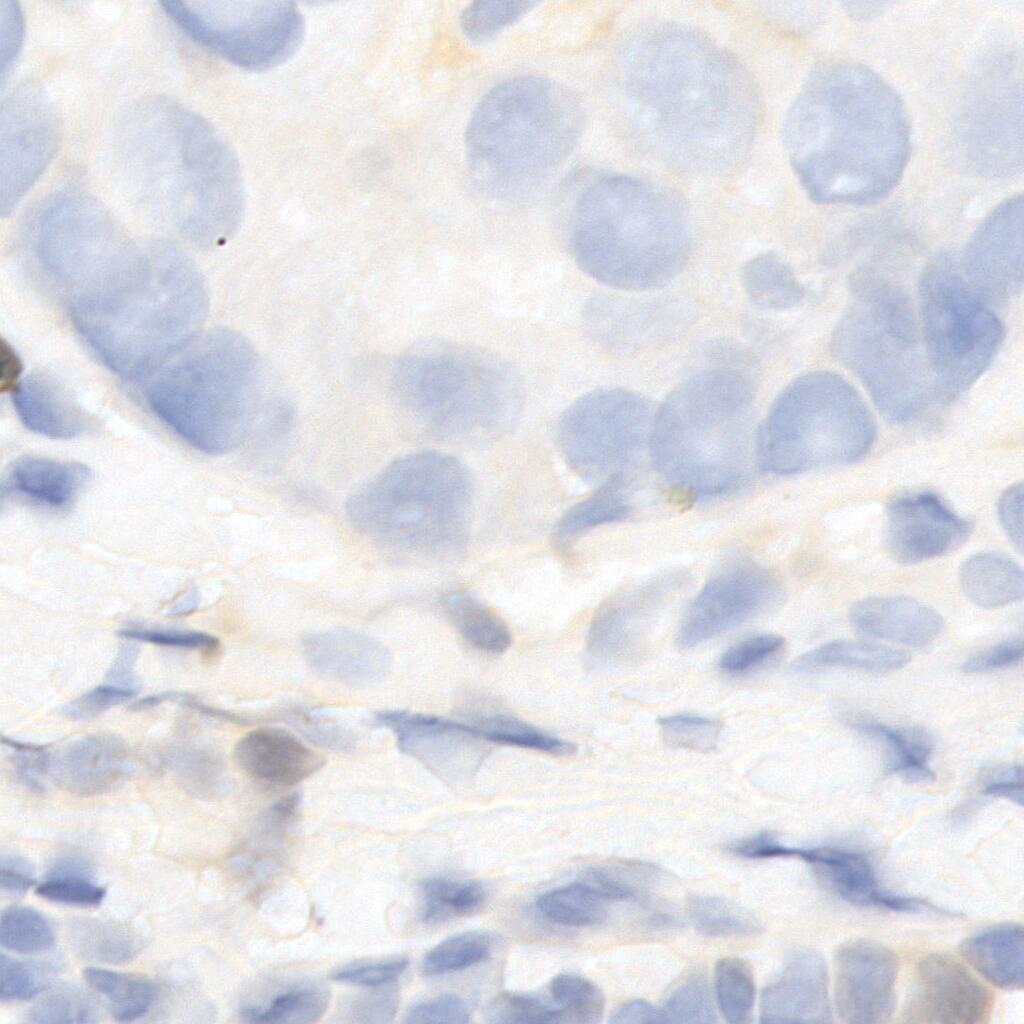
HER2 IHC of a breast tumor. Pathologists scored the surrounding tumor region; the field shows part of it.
Region's HER2 IHC score: 0 (negative).